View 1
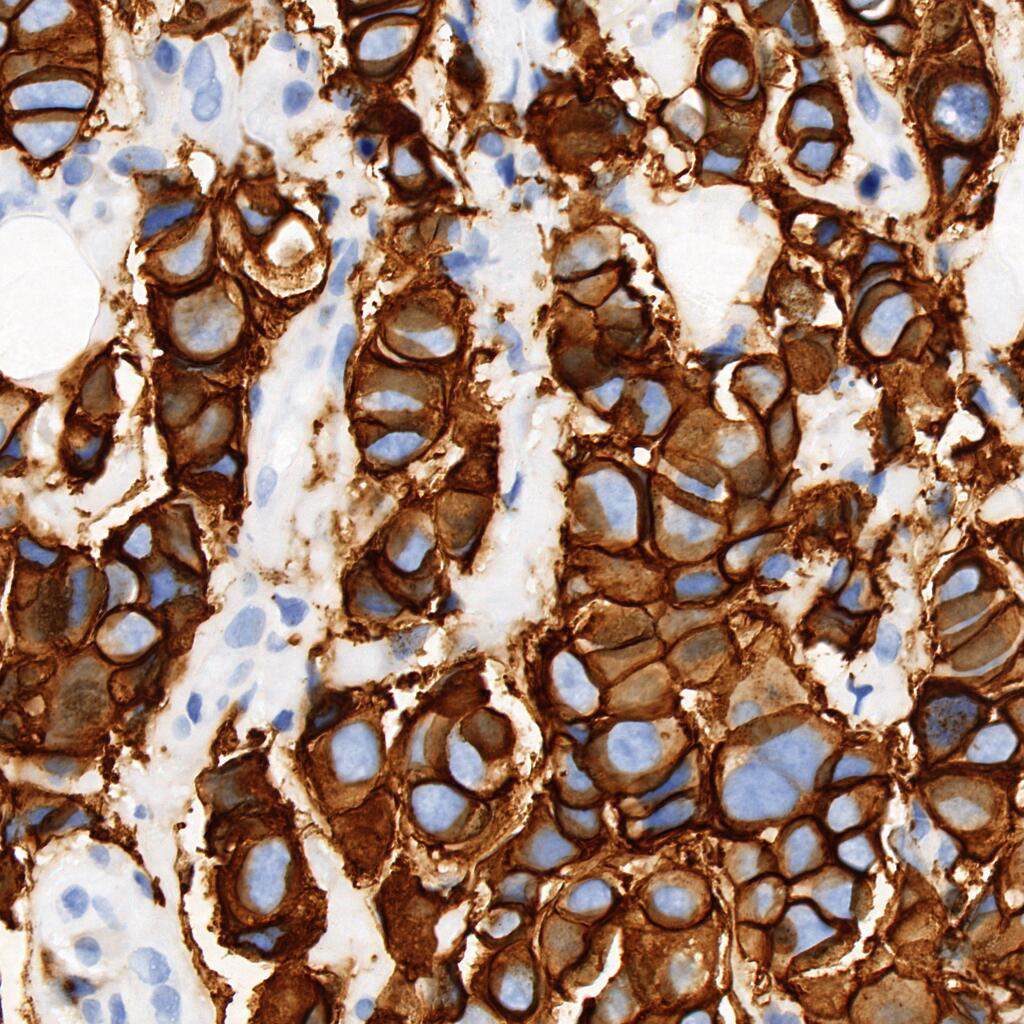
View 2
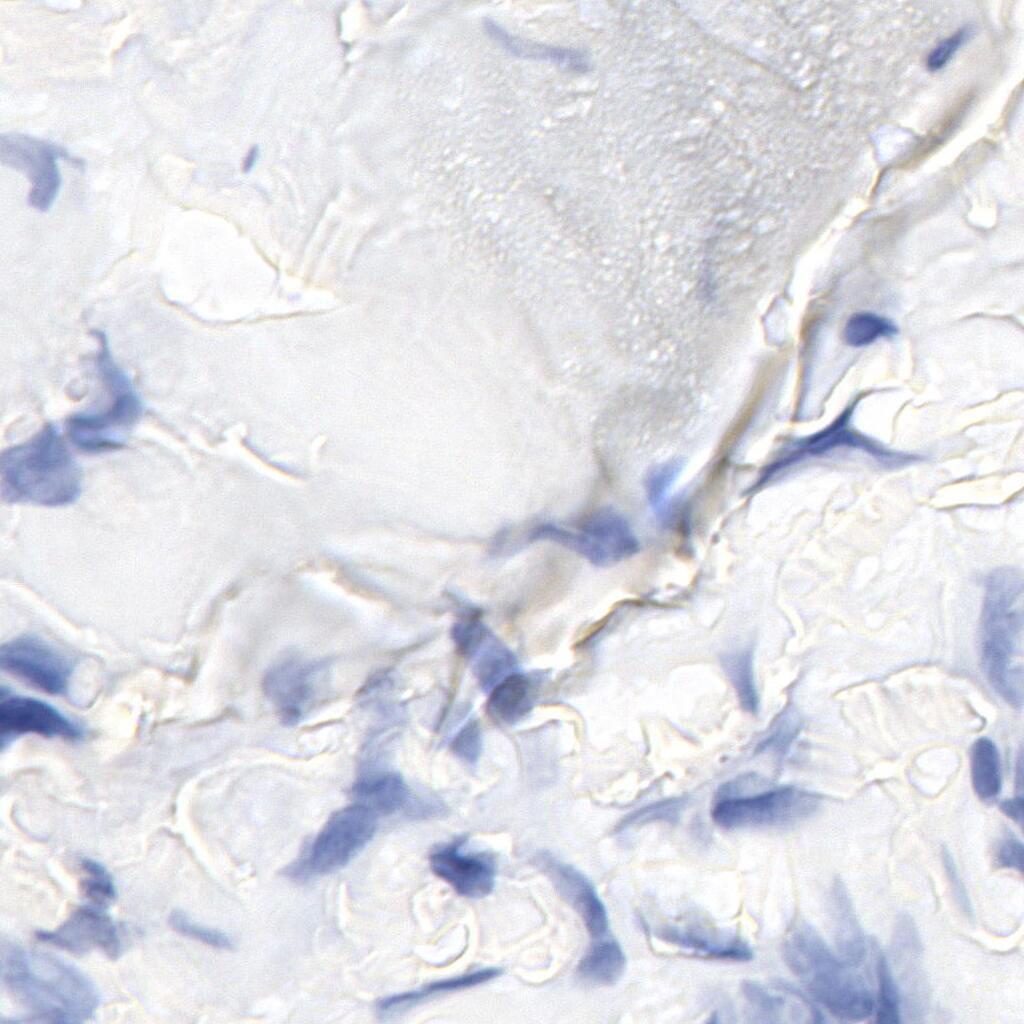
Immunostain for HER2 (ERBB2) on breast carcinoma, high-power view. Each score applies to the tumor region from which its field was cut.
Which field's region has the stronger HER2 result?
The region of View 1 (3+) scores higher than the region of View 2 (0).
View 1: positive.
View 2: negative.